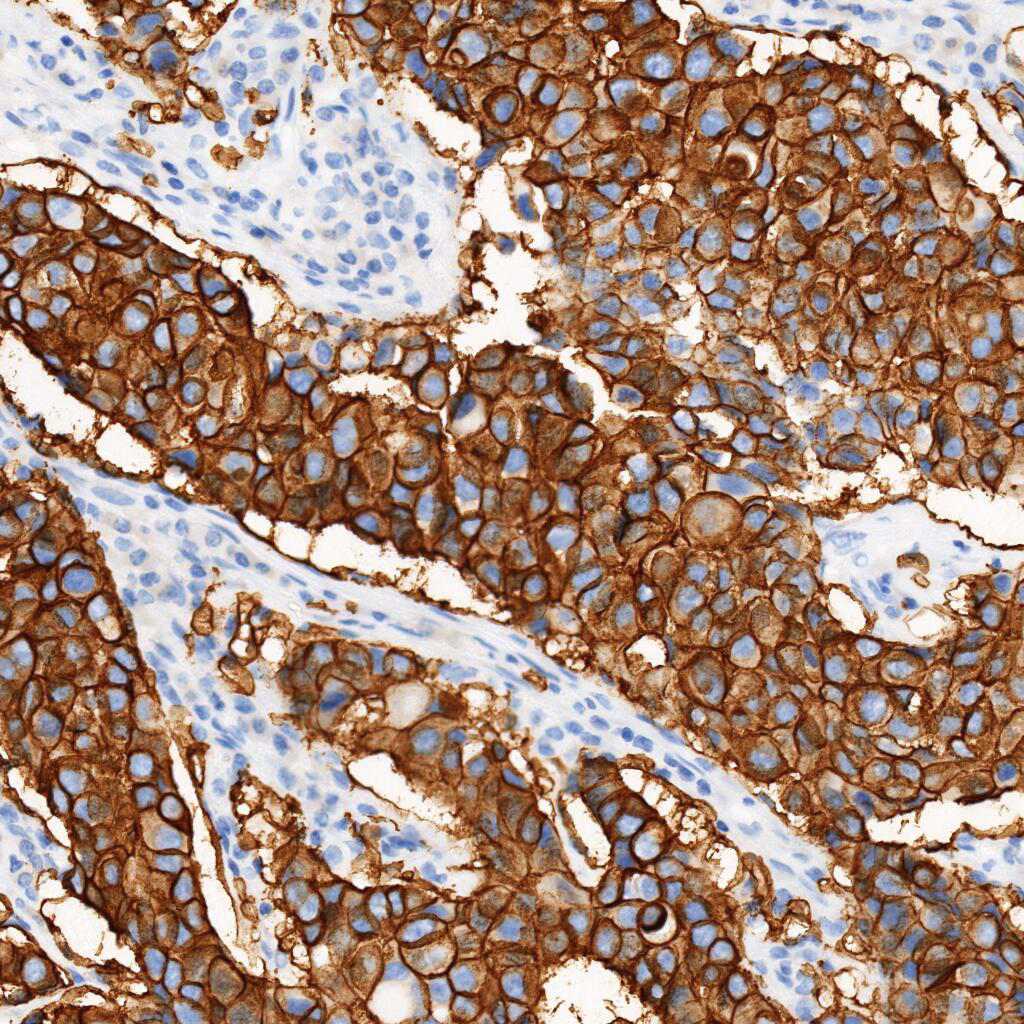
Breast carcinoma, HER2 immunostain.
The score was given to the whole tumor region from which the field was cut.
Region's HER2 IHC score: 3+, positive. This score means intense, complete circumferential membrane staining in over 10% of tumor cells.